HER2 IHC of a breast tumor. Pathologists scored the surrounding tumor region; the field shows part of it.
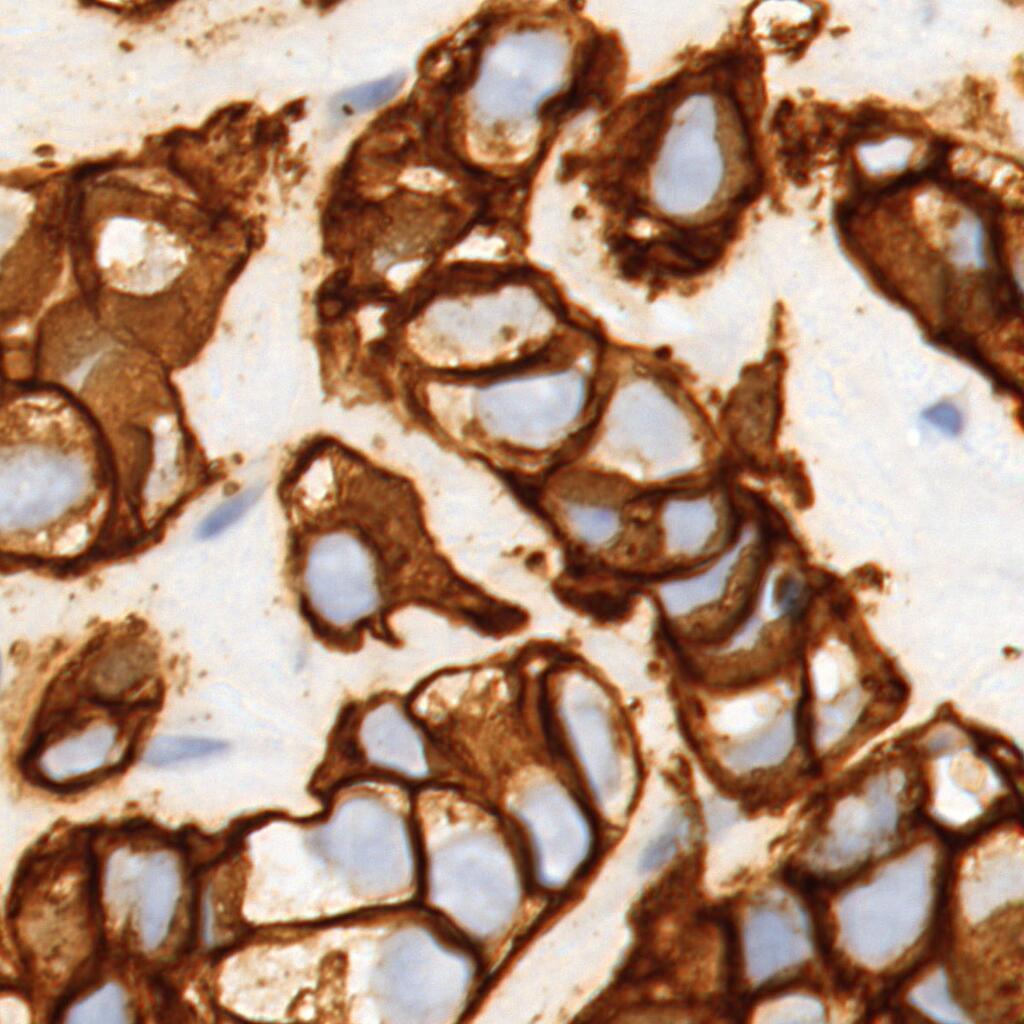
HER2 score of the region: 3+
Interpretation: positive